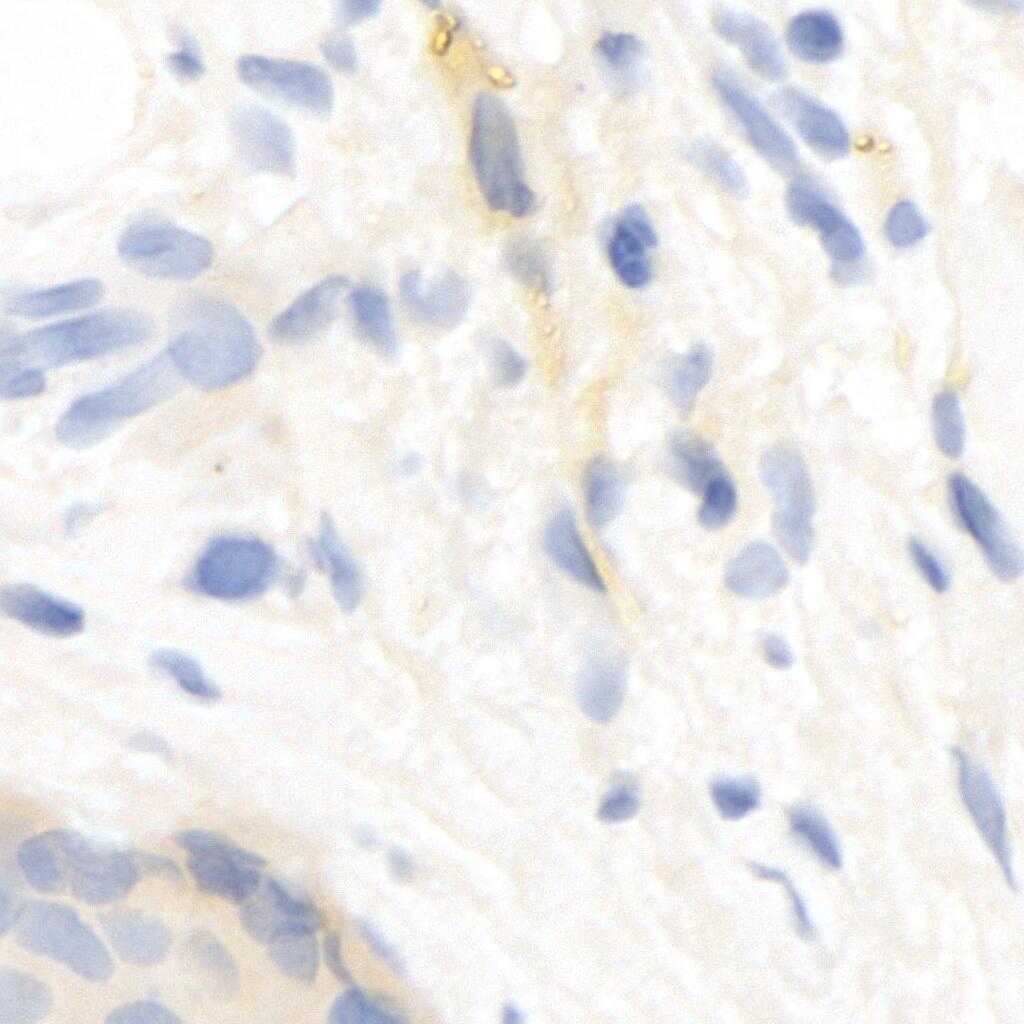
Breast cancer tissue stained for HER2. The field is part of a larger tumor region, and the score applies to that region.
HER2 score of the region: 0
Interpretation: negative